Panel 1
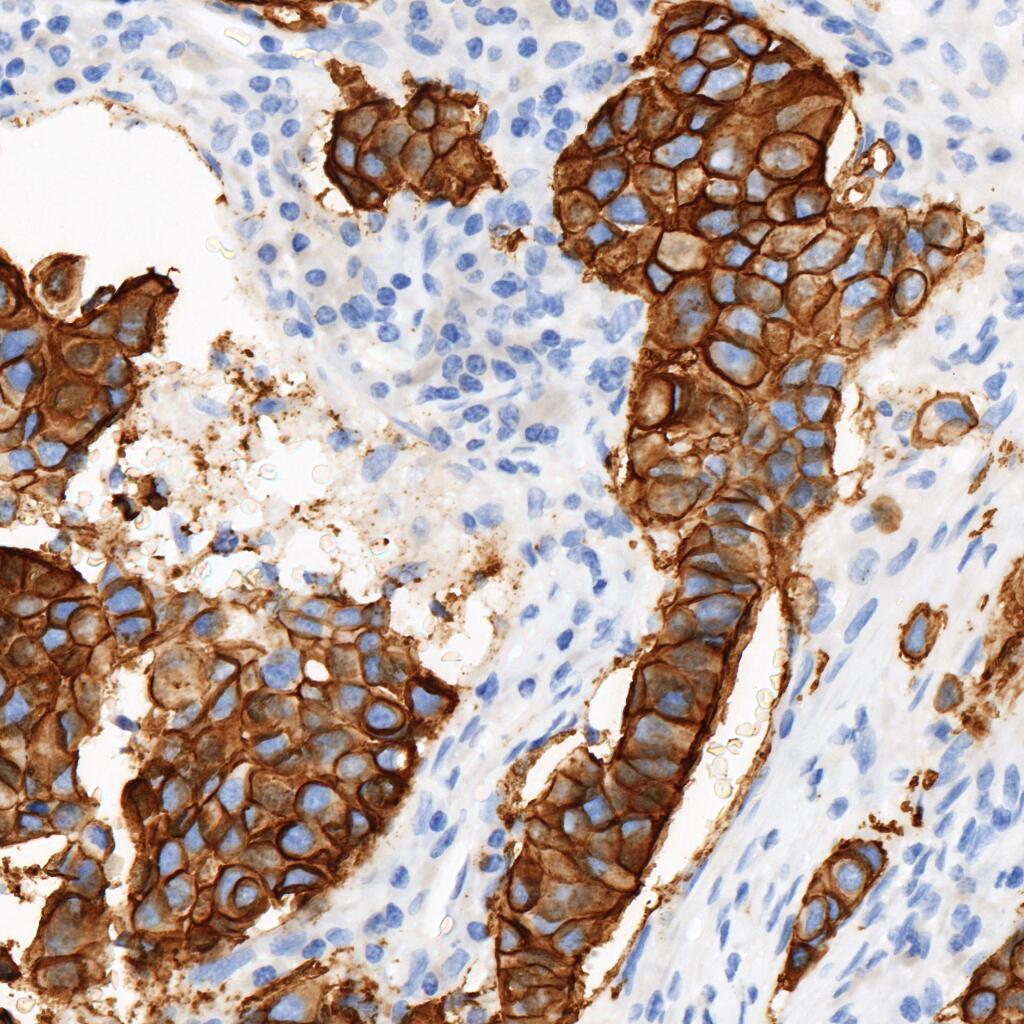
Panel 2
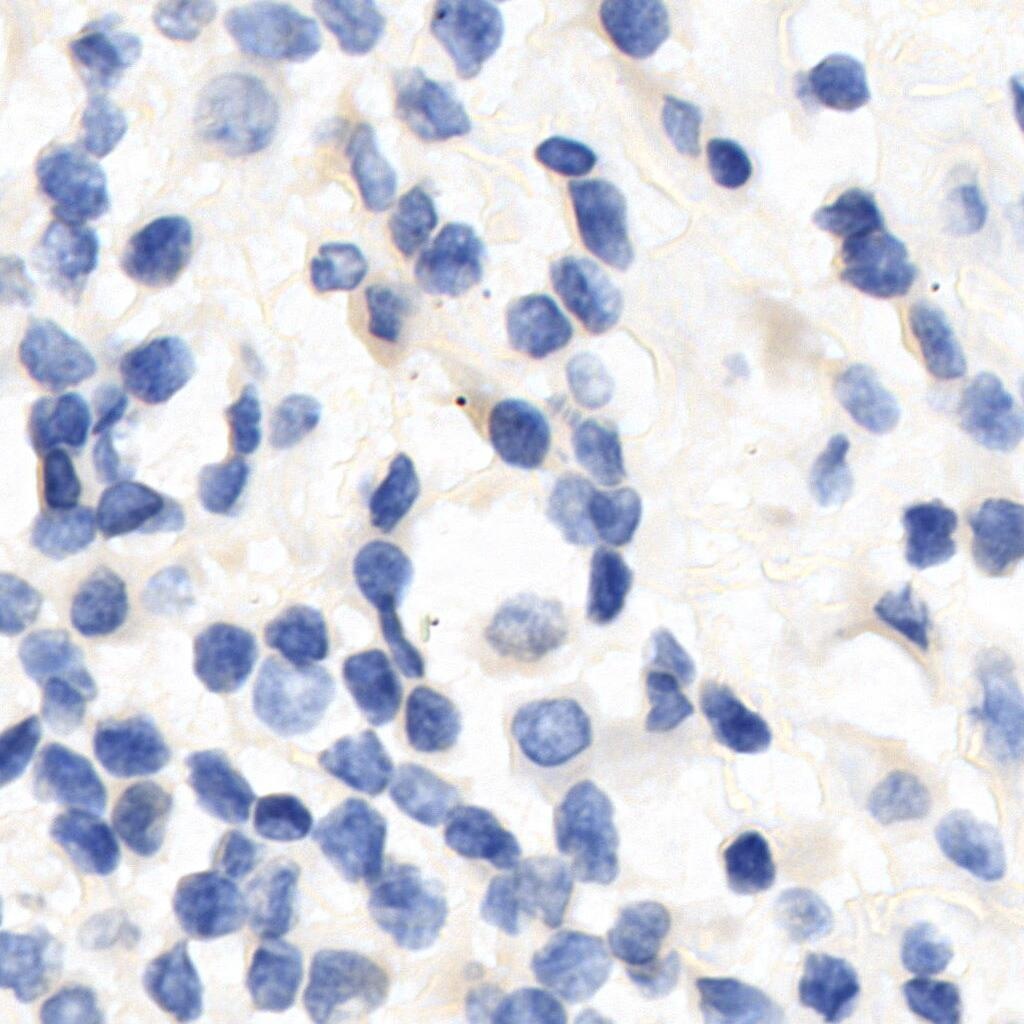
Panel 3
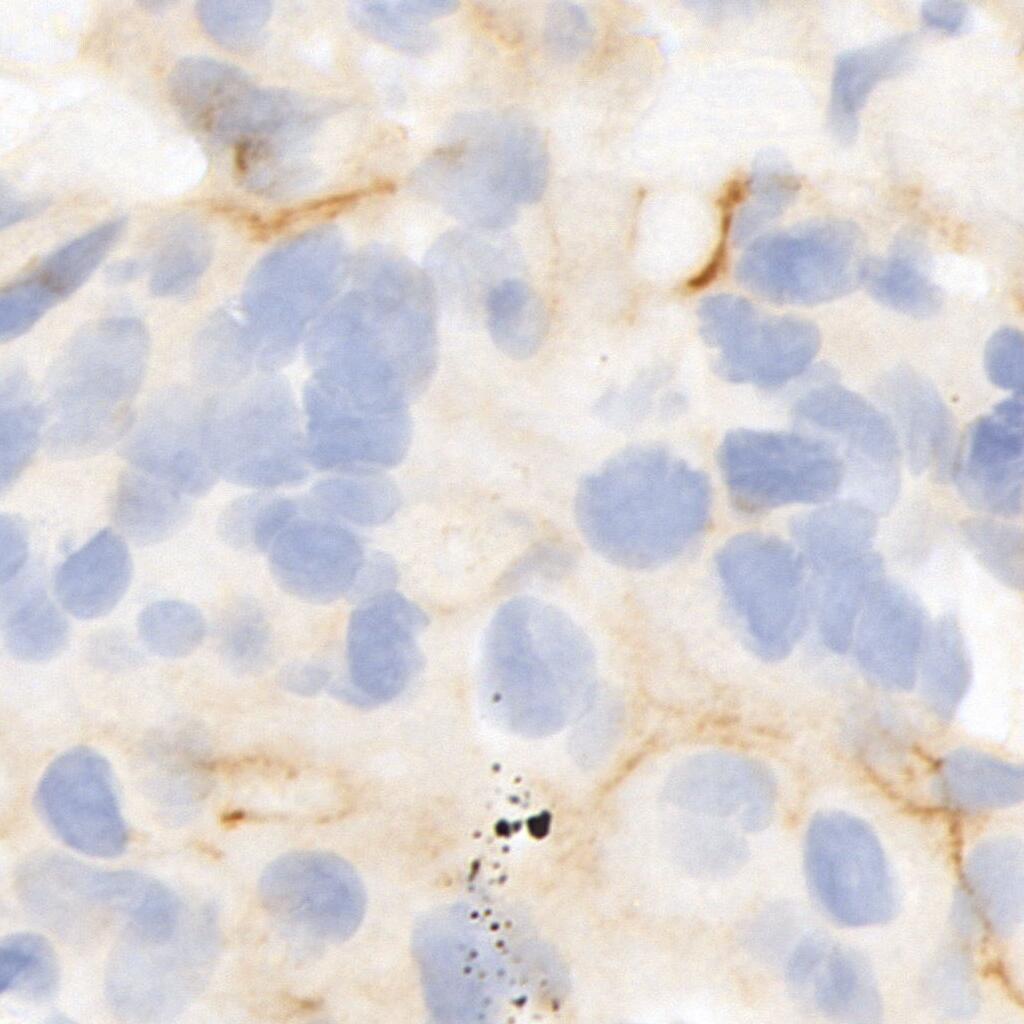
HER2 immunohistochemistry of breast cancer at high magnification.
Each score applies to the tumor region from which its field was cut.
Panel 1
HER2 score of the region: 3+ (positive). A patient's HER2 score is read over the whole tumor, not one field.
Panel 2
HER2 score of the region: 0 (negative).
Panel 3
The region scores 1+, a score defined as faint or weak, incomplete membrane staining. The result is negative.